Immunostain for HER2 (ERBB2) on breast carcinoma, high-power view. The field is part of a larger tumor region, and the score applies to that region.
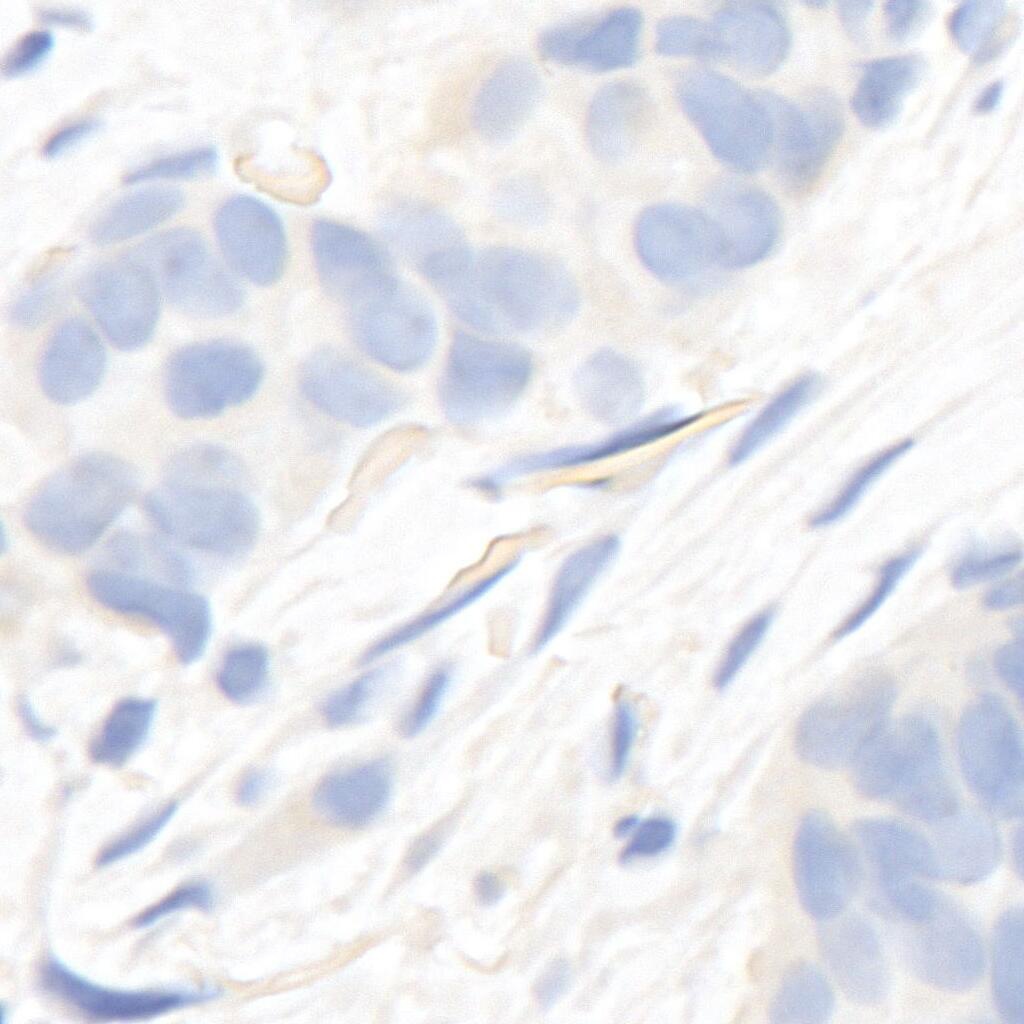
{"region_her2_ihc_score": "0", "interpretation": "negative"}